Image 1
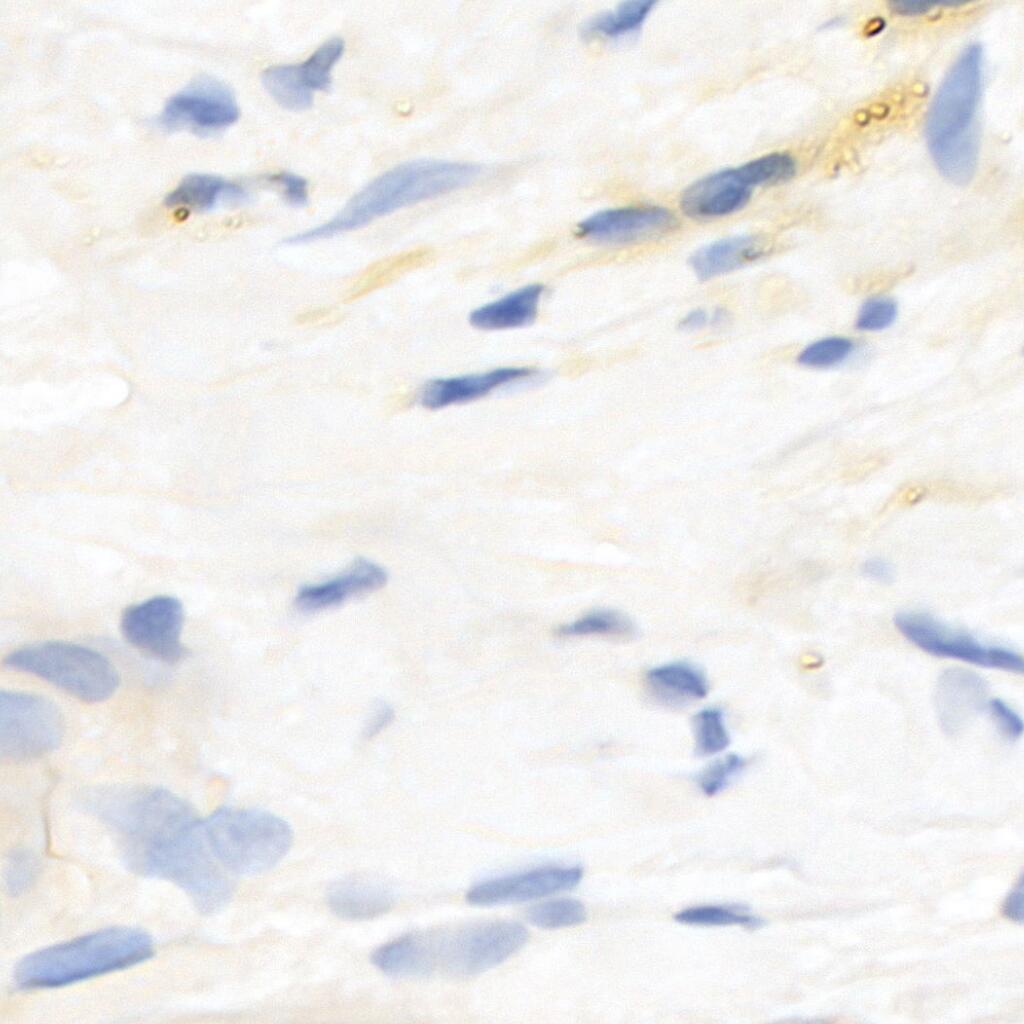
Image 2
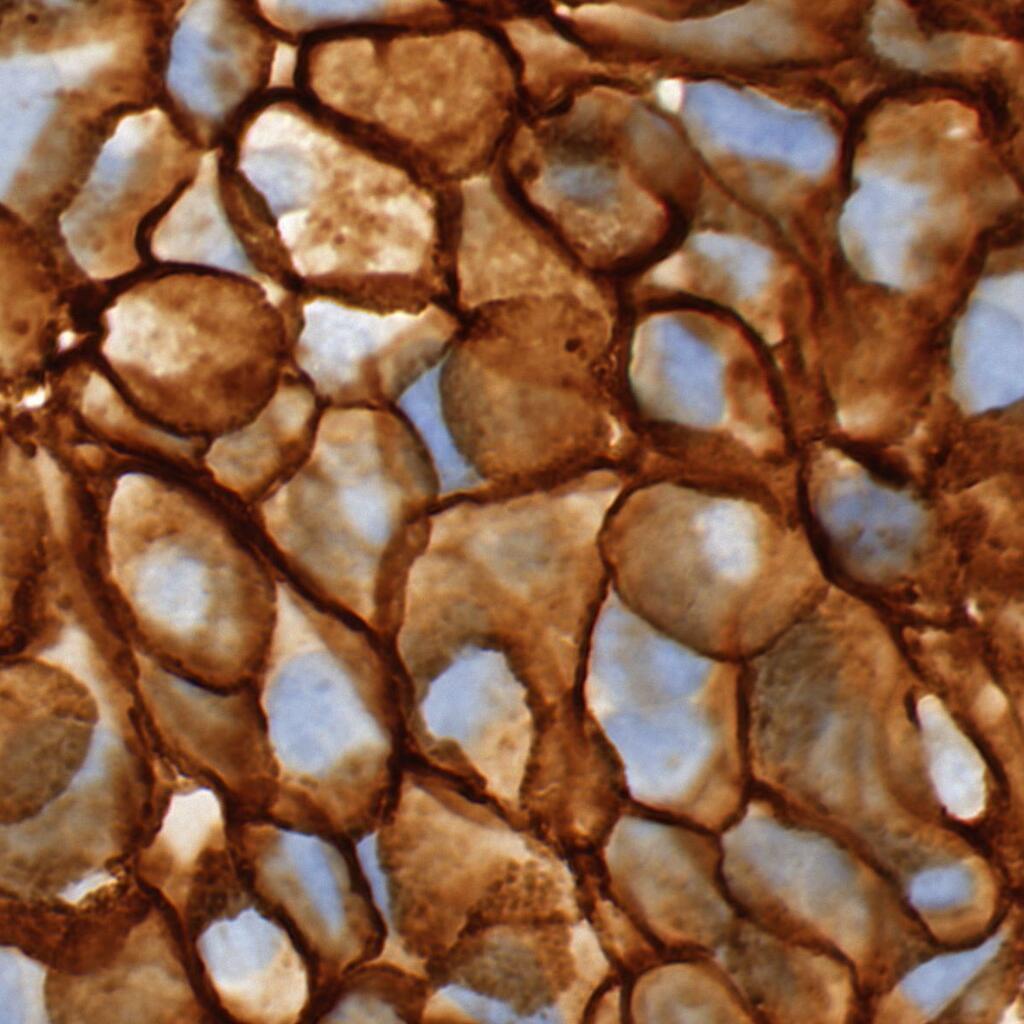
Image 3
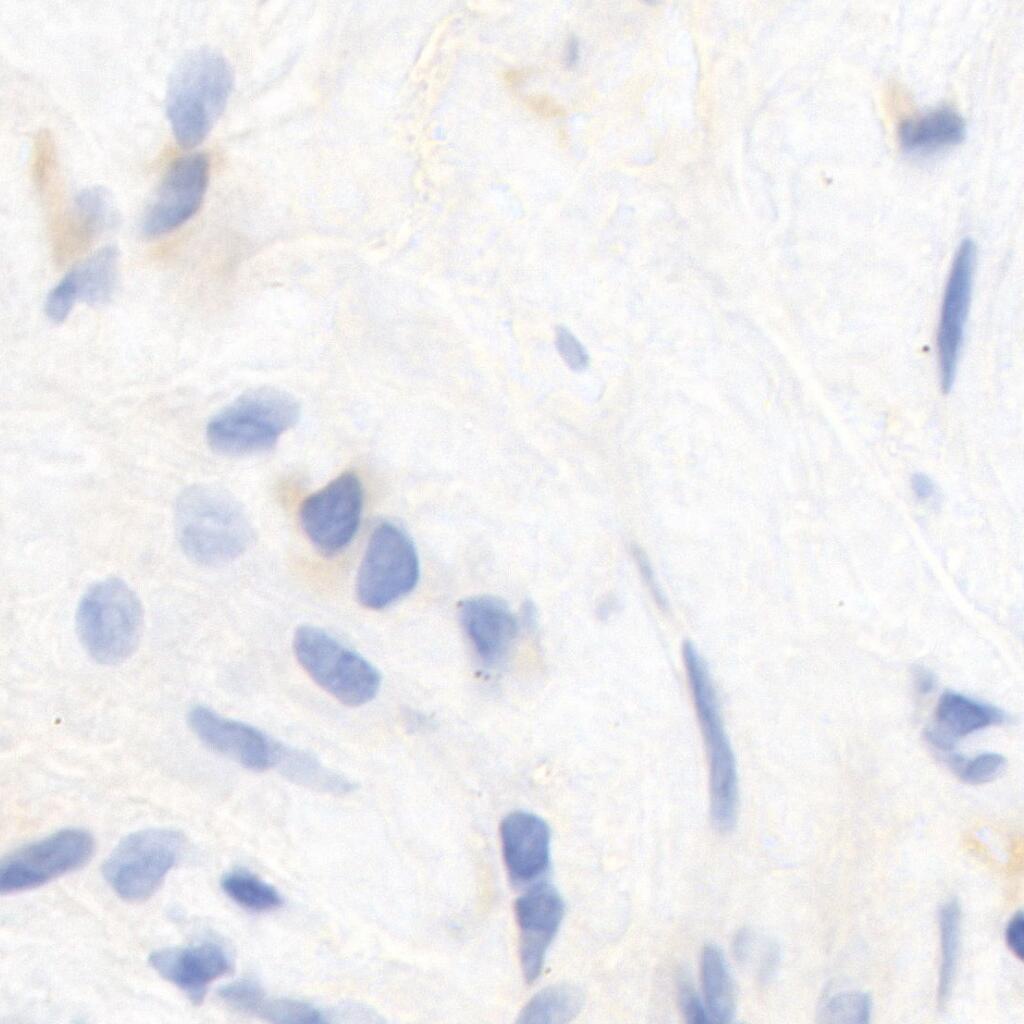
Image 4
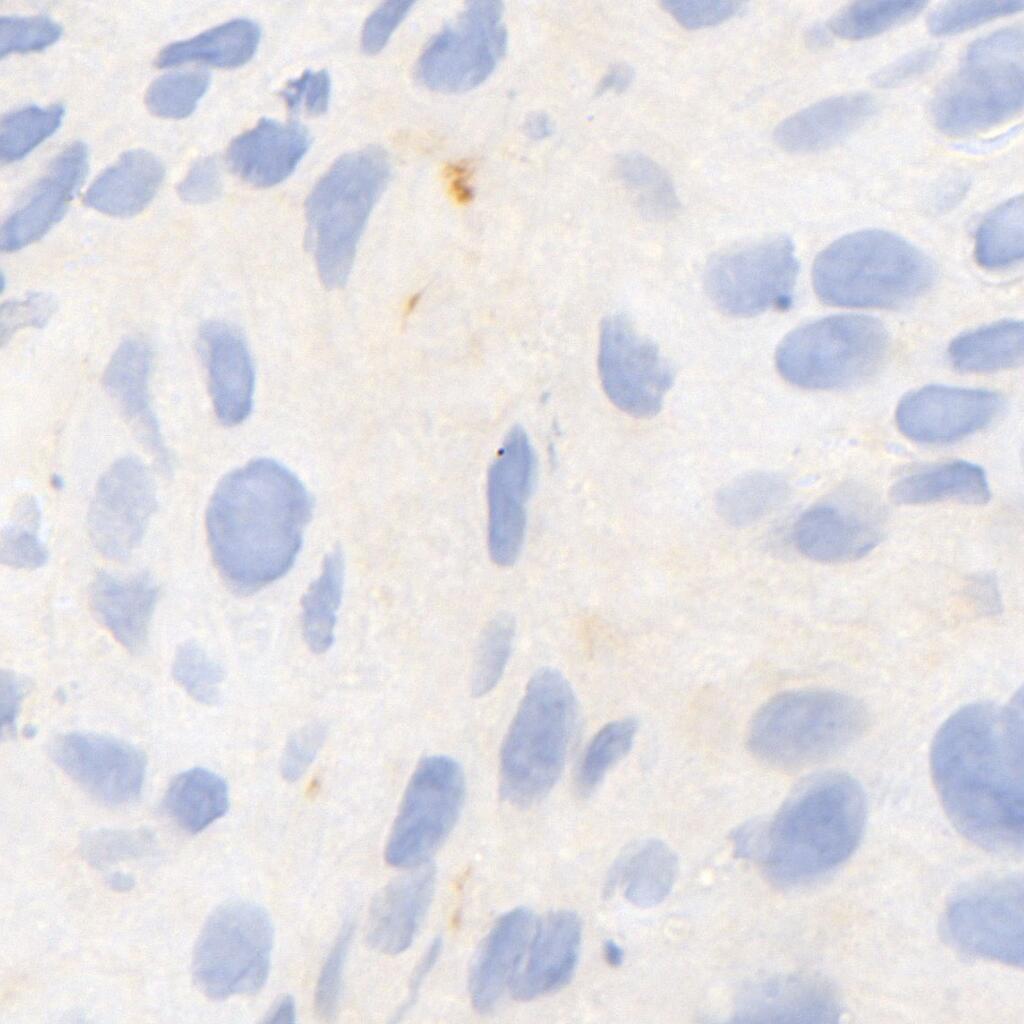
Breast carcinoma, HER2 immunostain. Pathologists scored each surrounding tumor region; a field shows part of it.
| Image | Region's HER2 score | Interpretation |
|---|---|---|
| 1 | 0 | negative |
| 2 | 3+ | positive |
| 3 | 0 | negative |
| 4 | 0 | negative |